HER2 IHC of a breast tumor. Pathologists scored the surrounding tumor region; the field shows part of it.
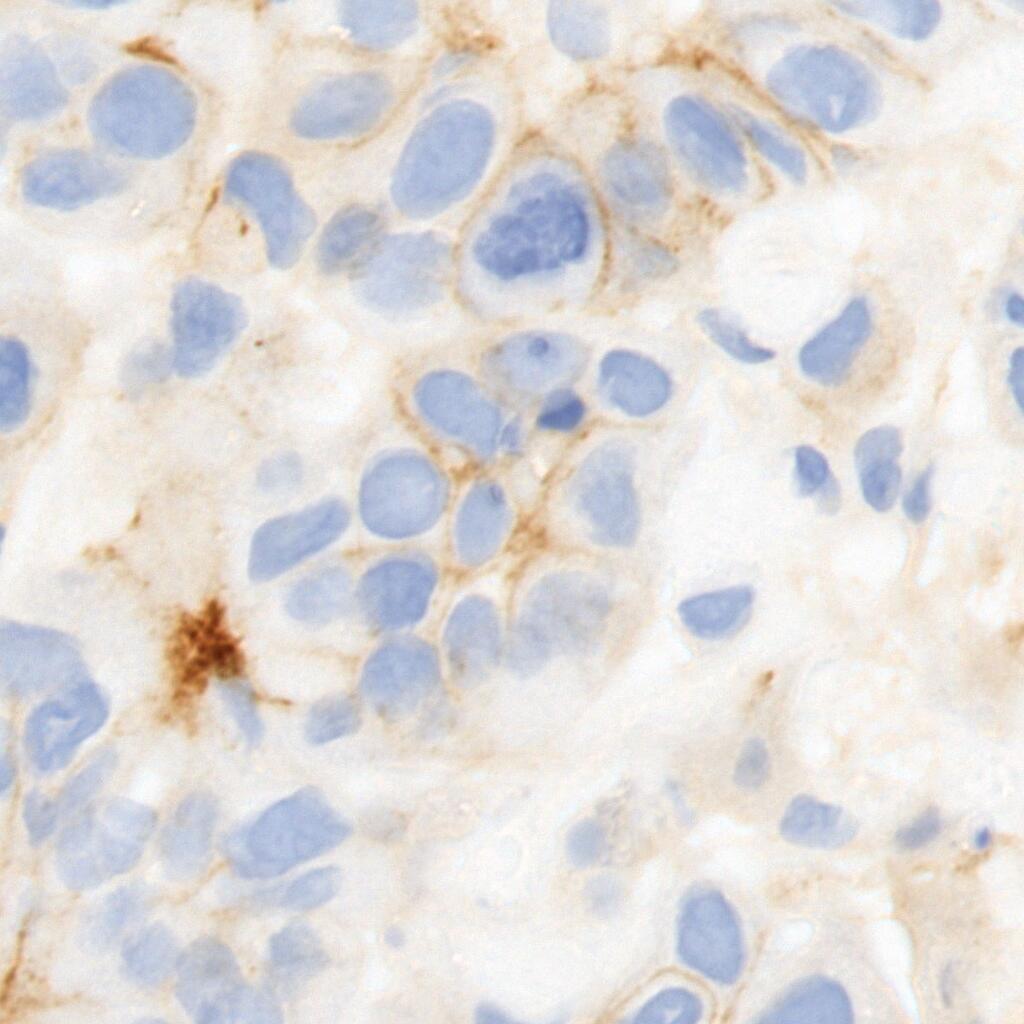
IHC score of the tumor region: 1+ (negative).